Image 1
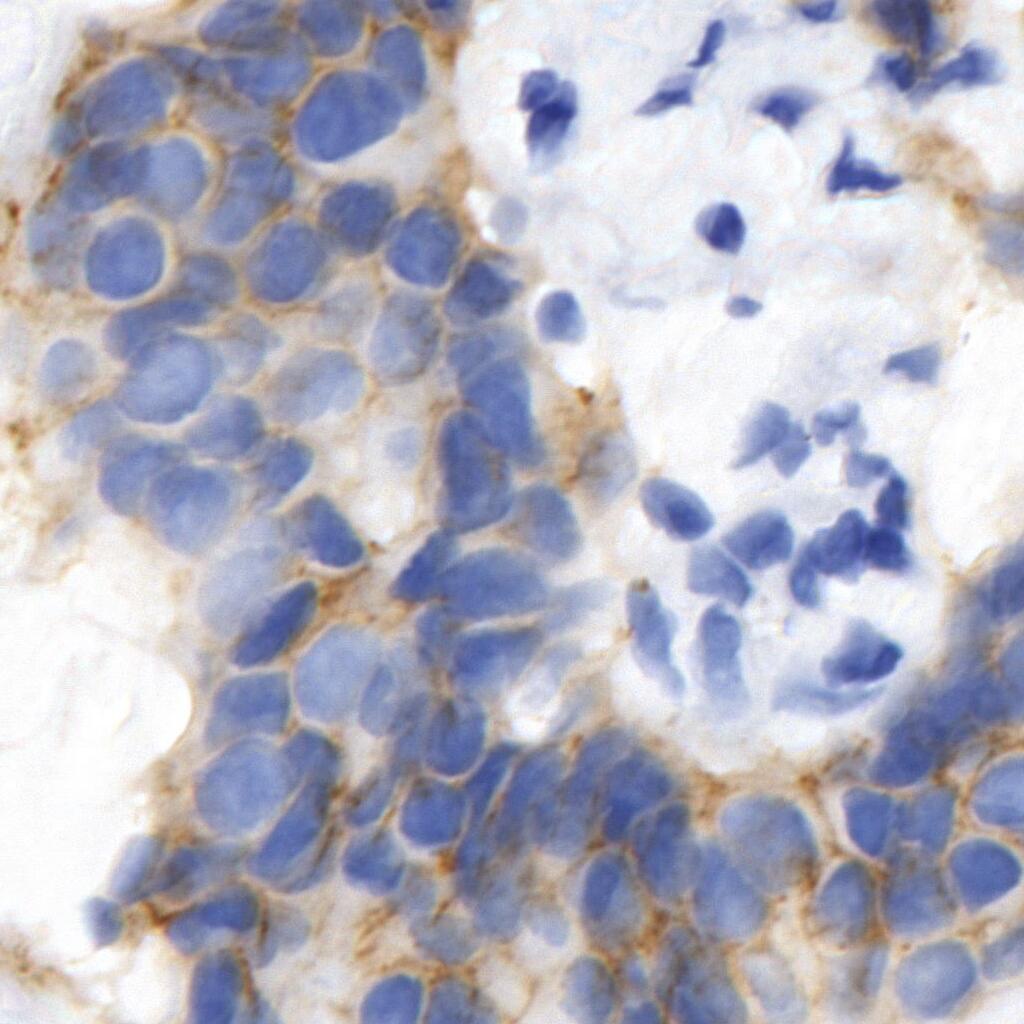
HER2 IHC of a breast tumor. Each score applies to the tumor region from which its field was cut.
{"region_her2_score": "1+", "interpretation": "negative"}
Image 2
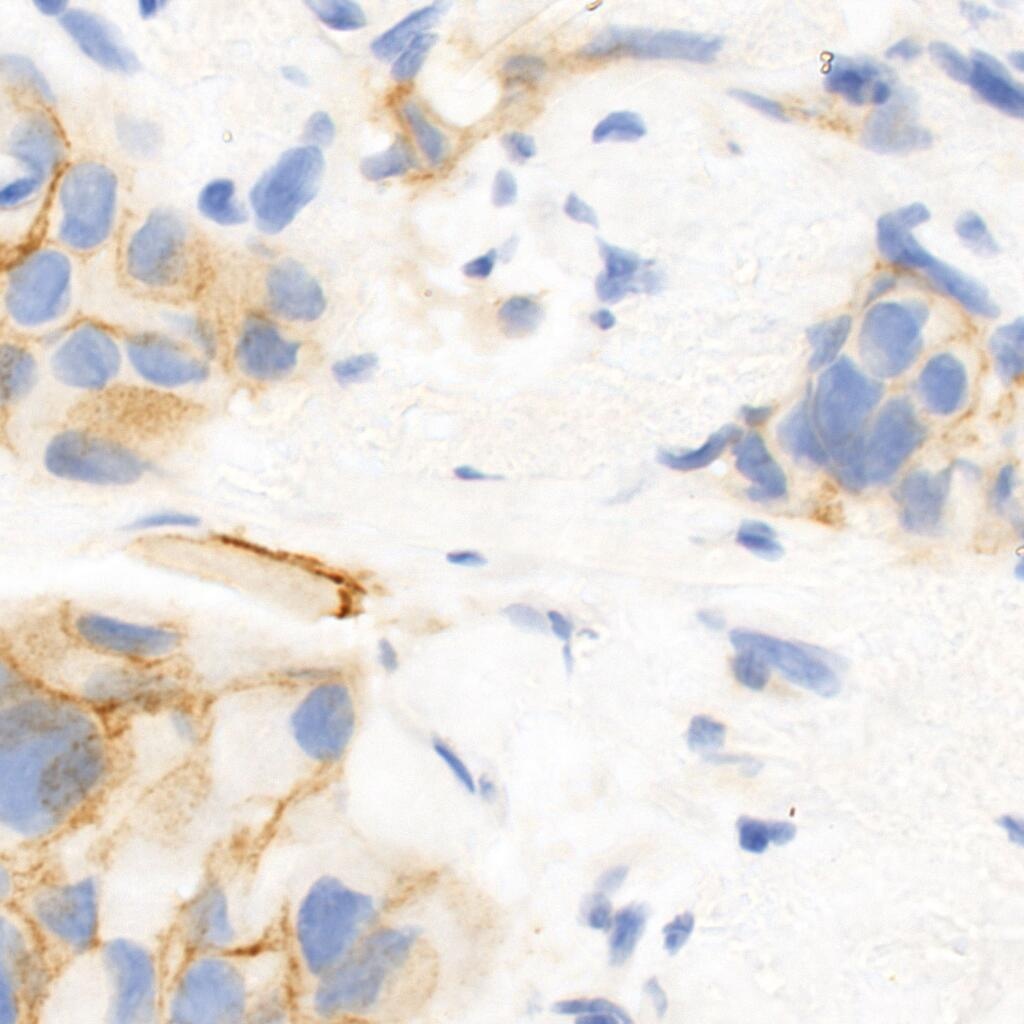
{"region_her2_score": "2+", "interpretation": "equivocal"}